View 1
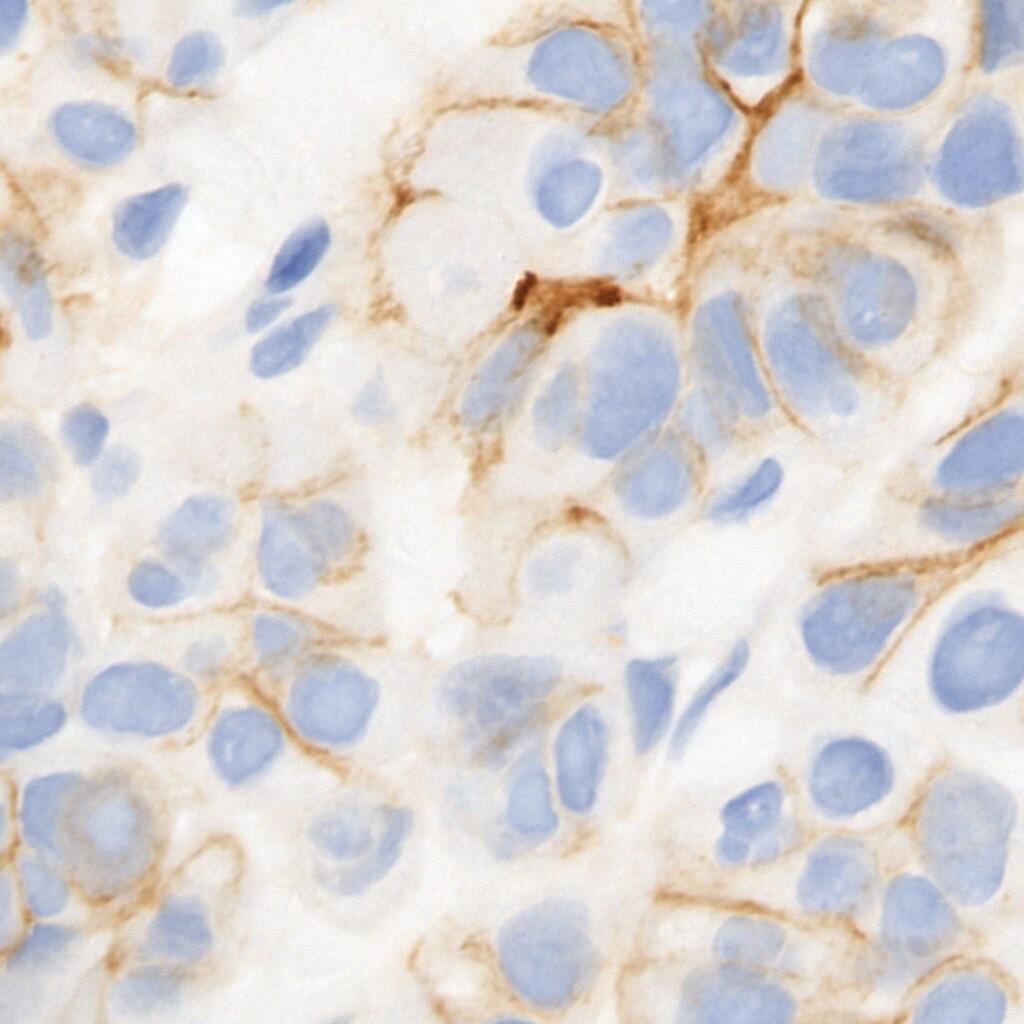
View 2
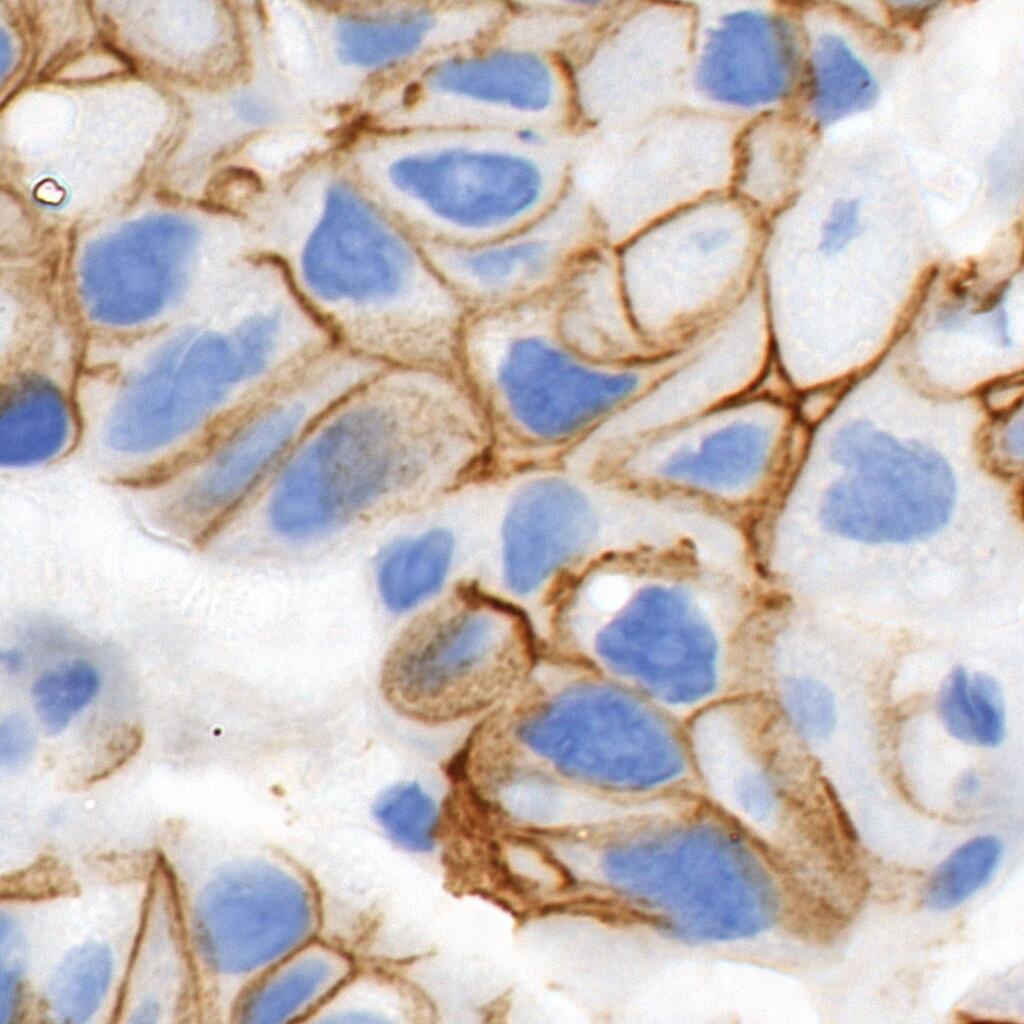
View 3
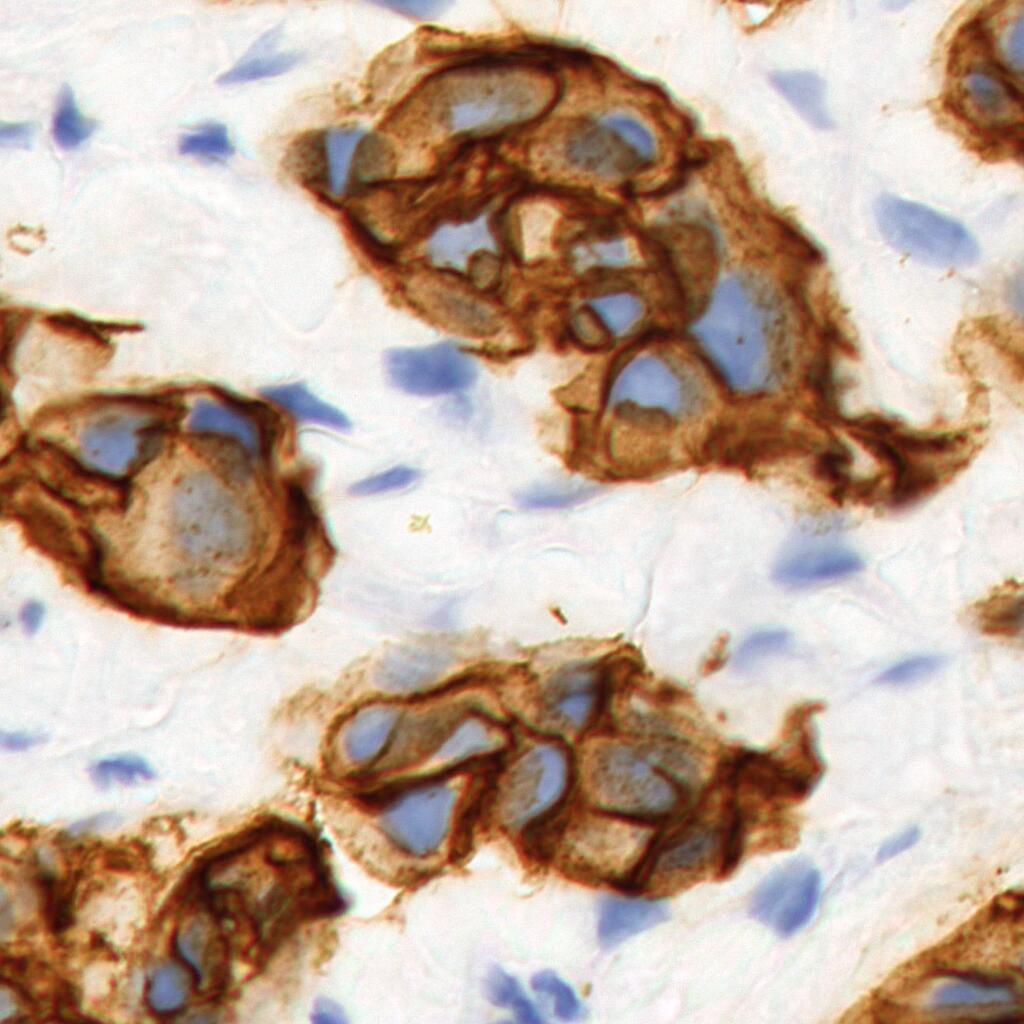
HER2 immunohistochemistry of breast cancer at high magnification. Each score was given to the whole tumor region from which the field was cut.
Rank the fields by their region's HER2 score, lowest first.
View 1 (1+), View 2 (2+), View 3 (3+).
View 1: negative.
View 2: equivocal.
View 3: positive.